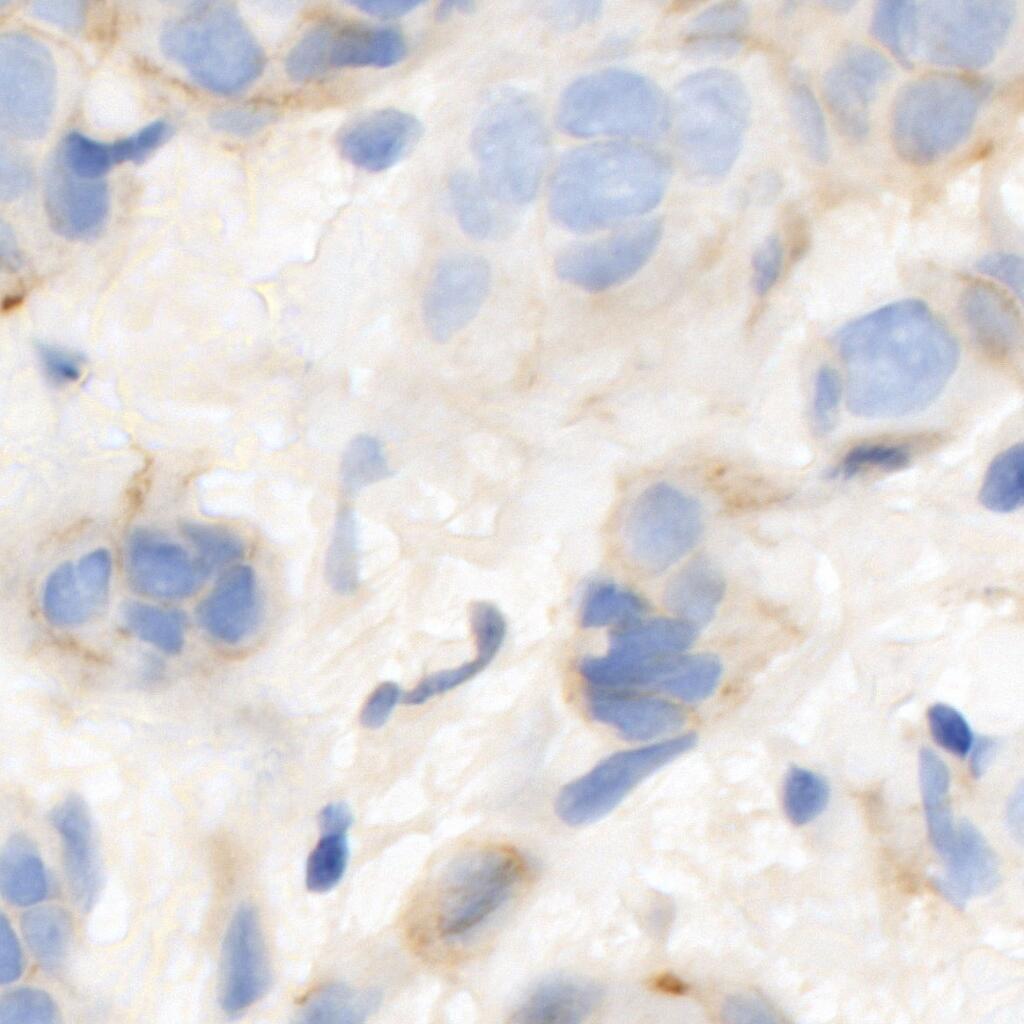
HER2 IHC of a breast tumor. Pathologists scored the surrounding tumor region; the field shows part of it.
{"region_her2_ihc_score": "1+", "interpretation": "negative"}